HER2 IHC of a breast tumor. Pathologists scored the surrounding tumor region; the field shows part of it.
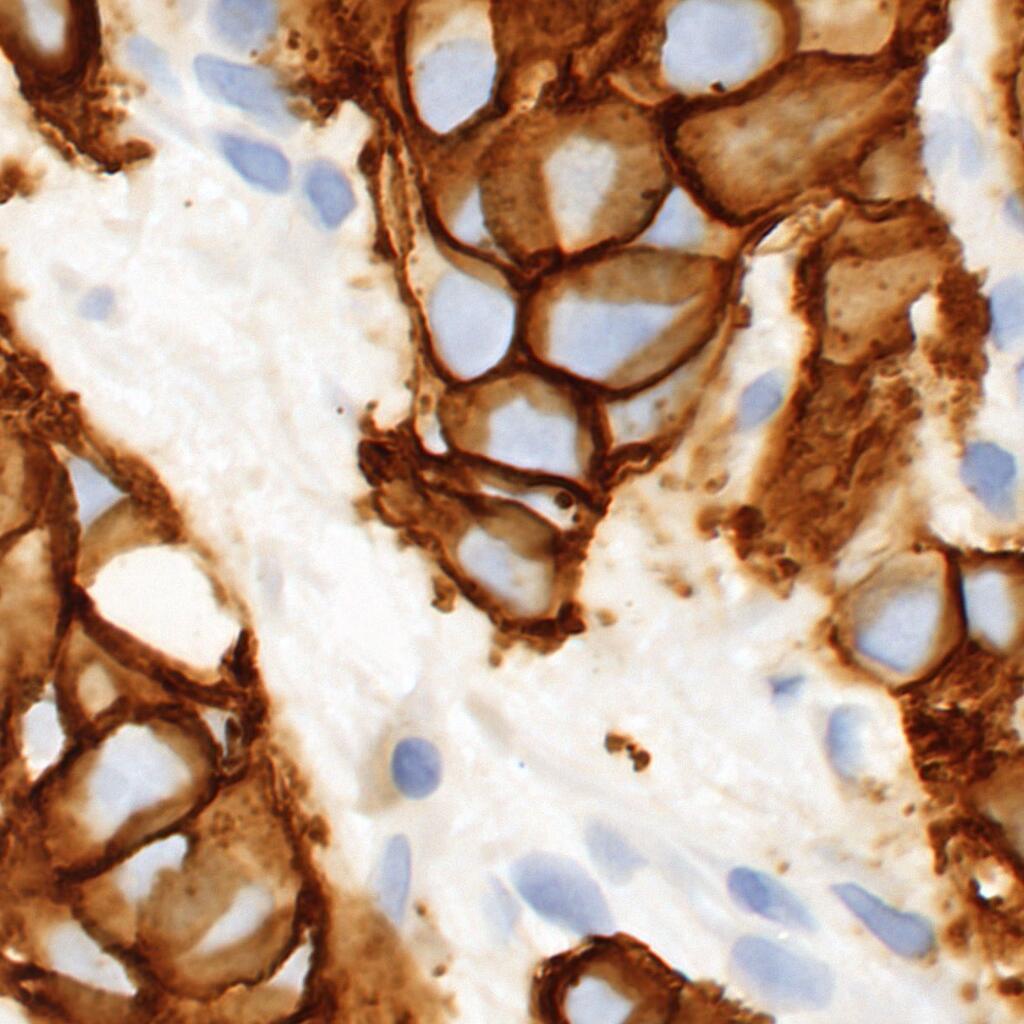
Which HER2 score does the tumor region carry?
HER2 score of the region: 3+, positive. This score means intense, complete circumferential membrane staining in over 10% of tumor cells.